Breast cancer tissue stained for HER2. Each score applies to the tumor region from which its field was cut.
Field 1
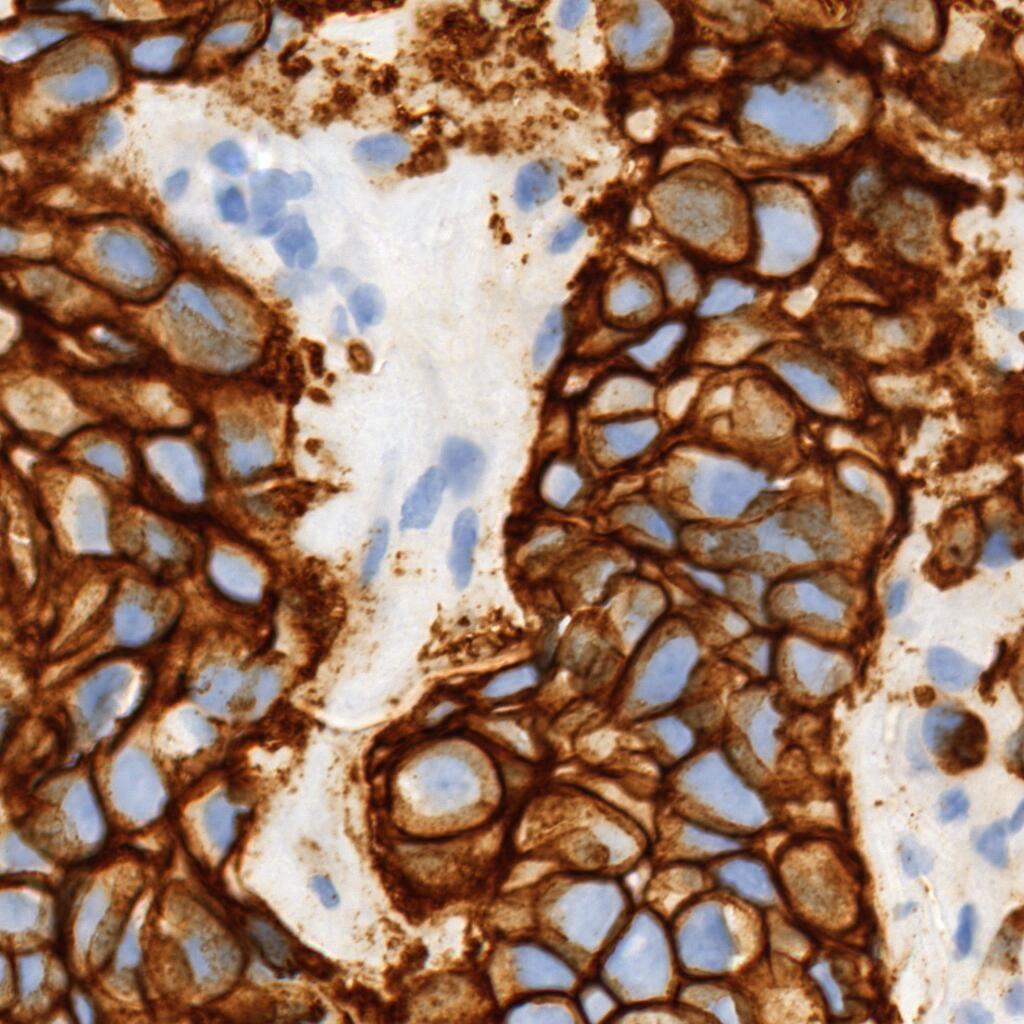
HER2 score of the region: 3+, positive. This score means strong, complete circumferential membrane staining in more than 10% of tumor cells. A patient's HER2 score is read over the whole tumor, not one field.
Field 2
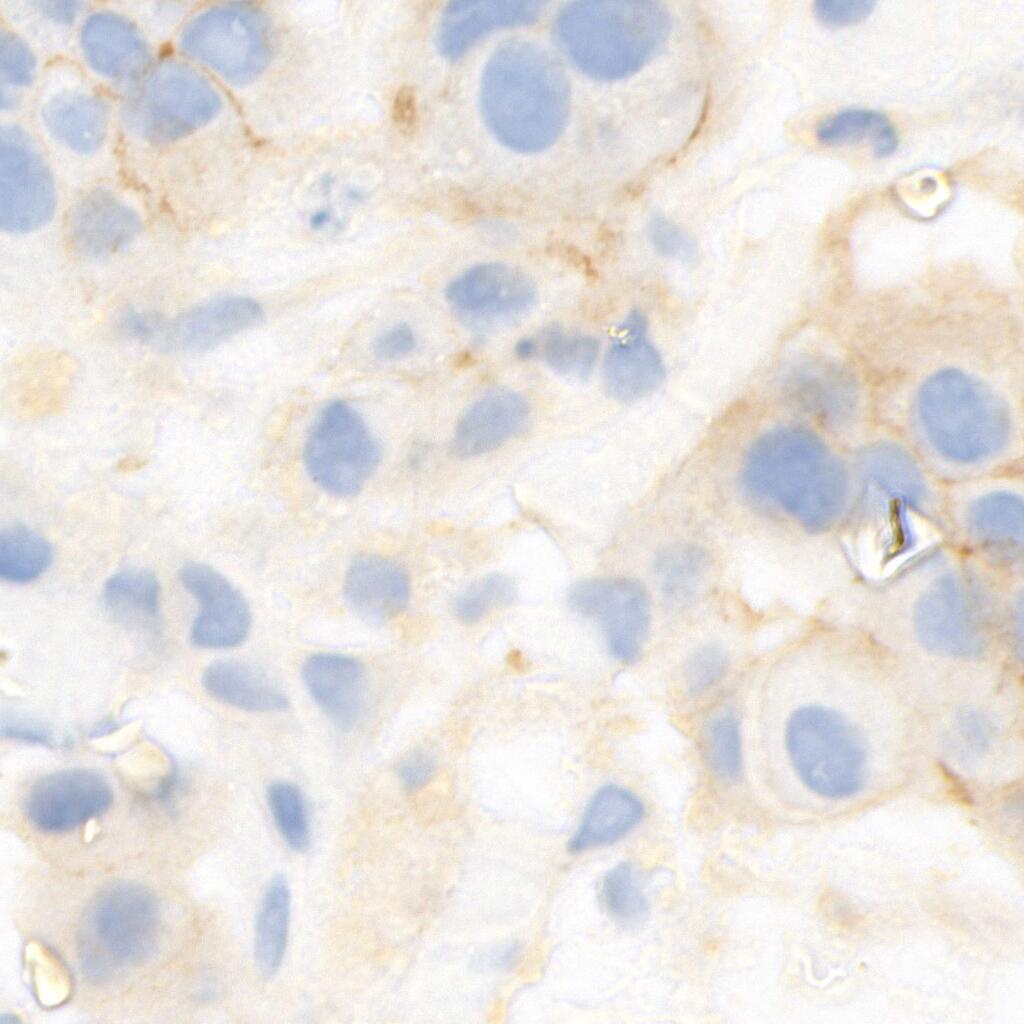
HER2 score of the region: 1+, negative. This score means faint or weak, incomplete membrane staining.
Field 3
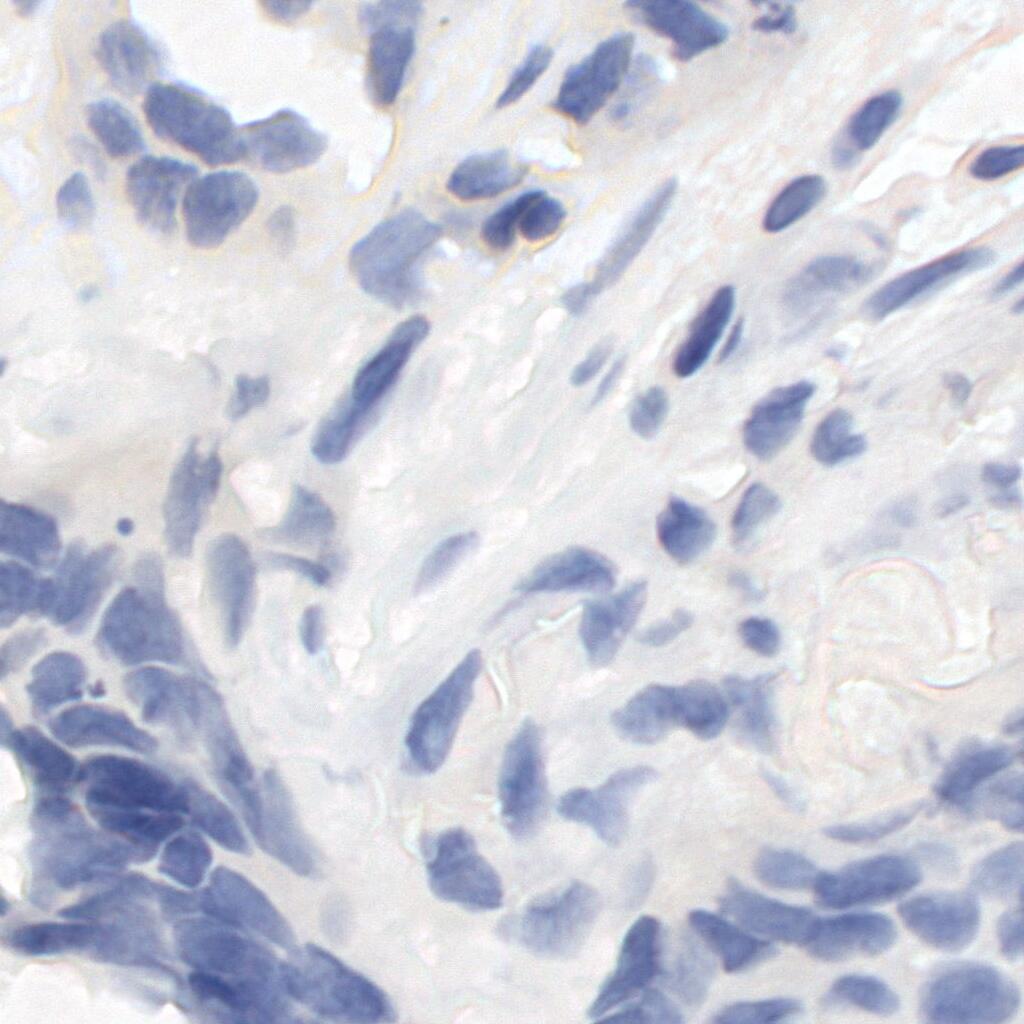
HER2 score of the region: 0 (negative).
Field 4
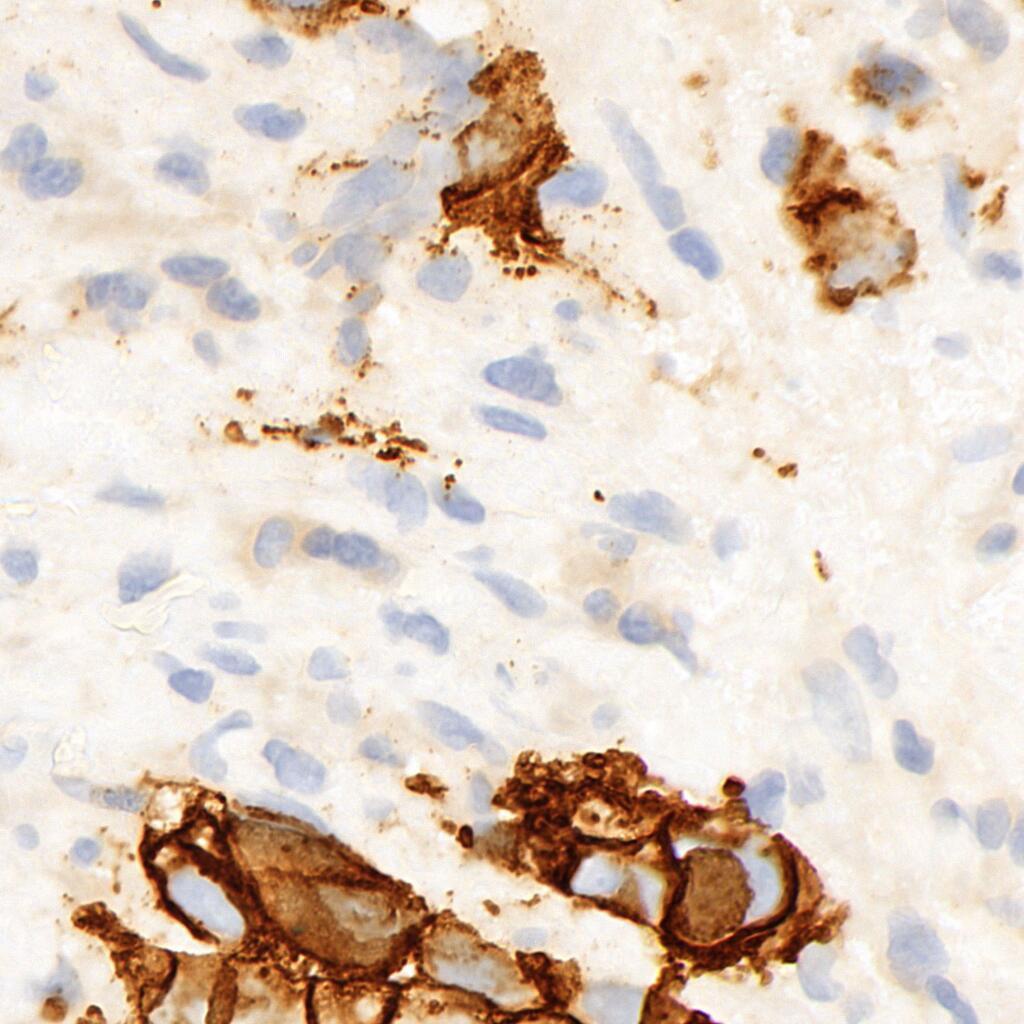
IHC score of the tumor region: 3+ (positive).